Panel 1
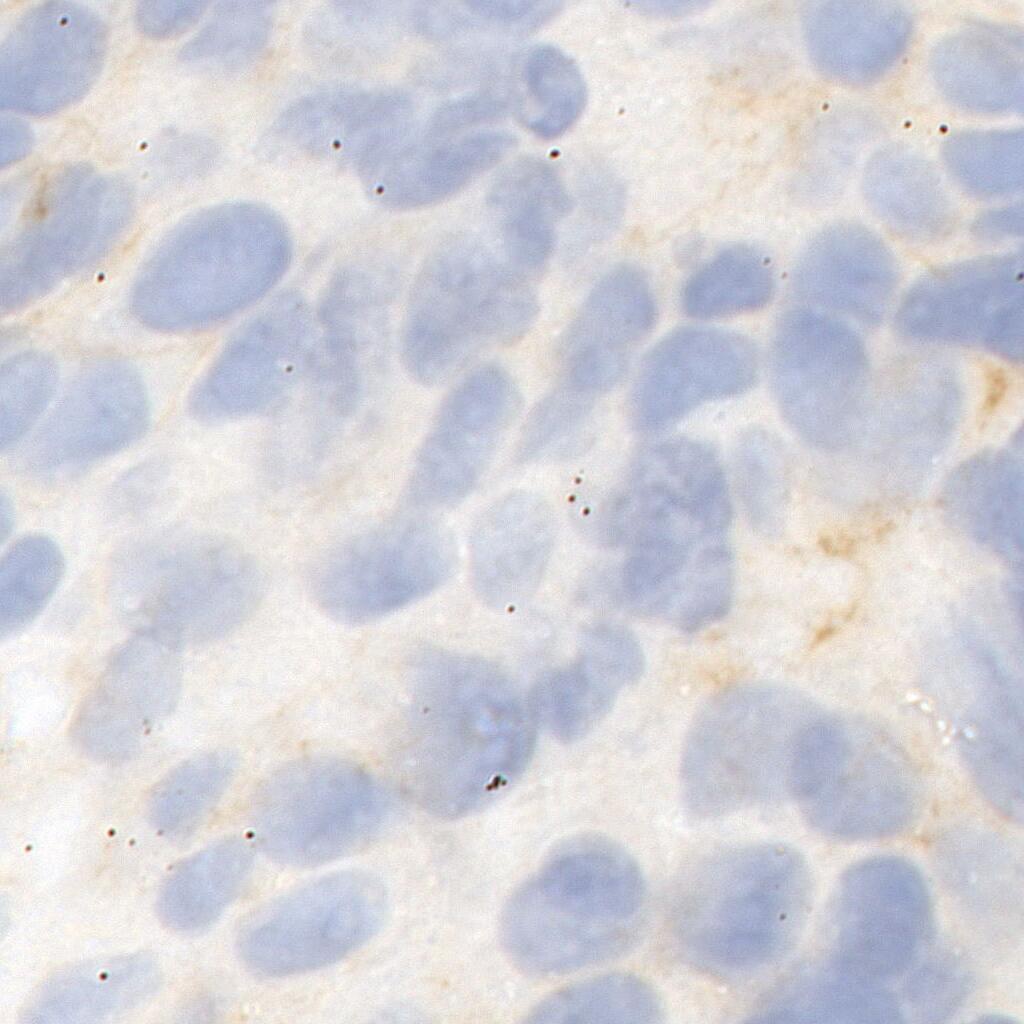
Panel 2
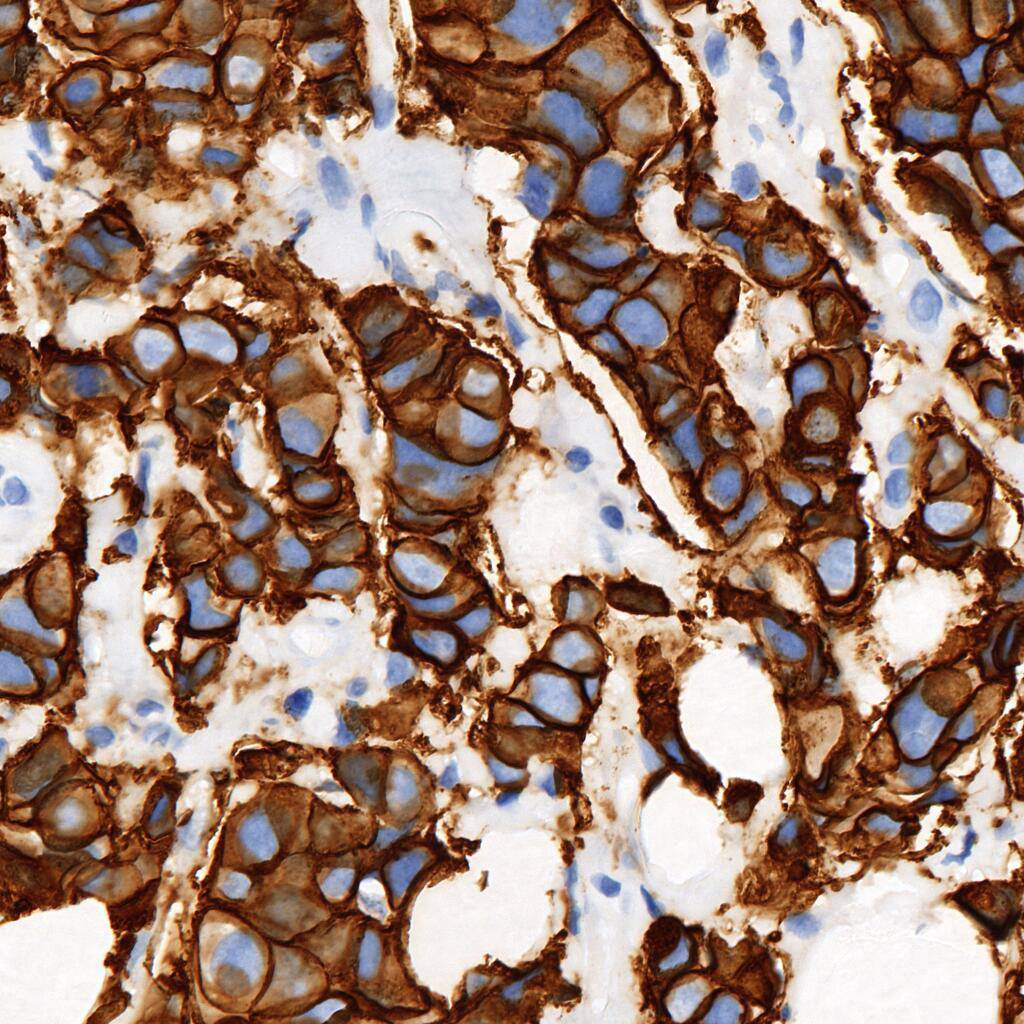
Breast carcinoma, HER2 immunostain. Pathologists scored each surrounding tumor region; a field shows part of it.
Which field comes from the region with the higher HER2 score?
The region of Panel 2 (3+) scores higher than the region of Panel 1 (0).
Panel 1: negative.
Panel 2: positive.